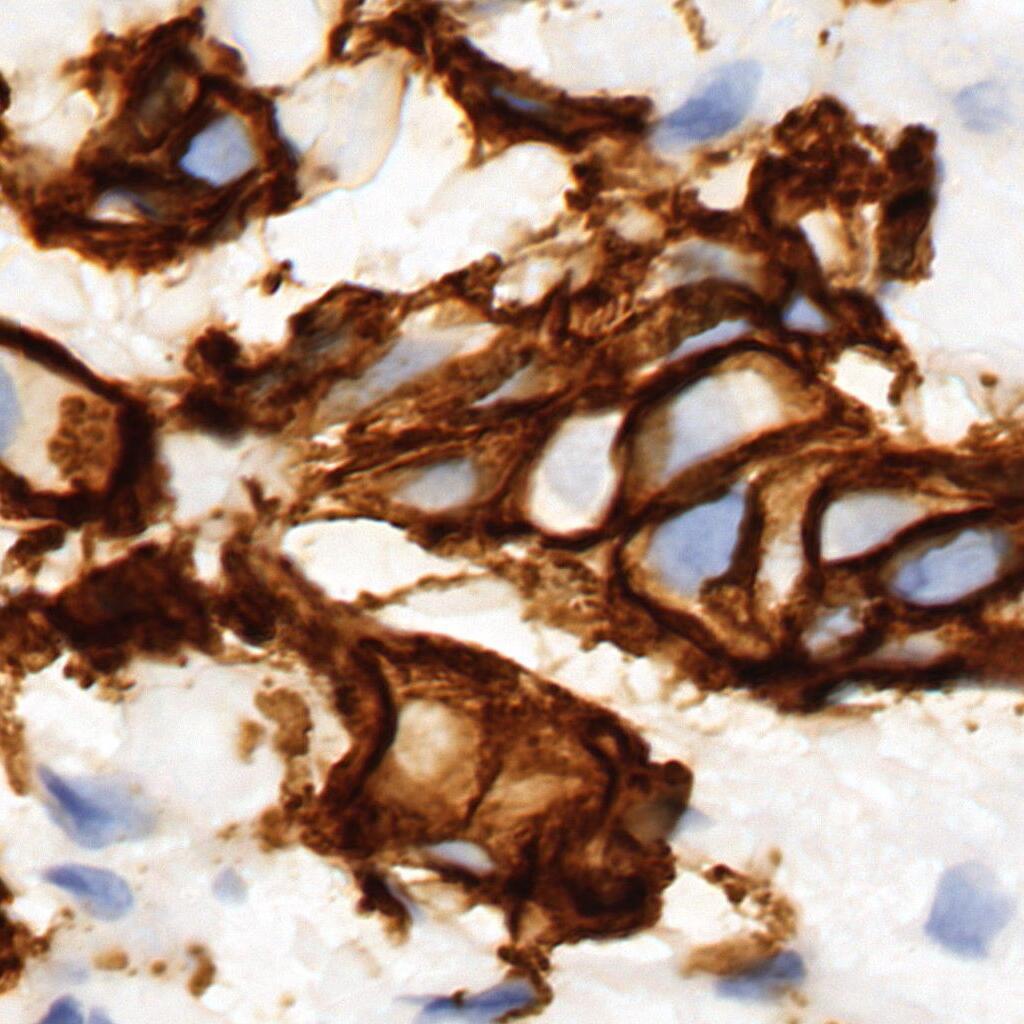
Breast carcinoma, HER2 immunostain.
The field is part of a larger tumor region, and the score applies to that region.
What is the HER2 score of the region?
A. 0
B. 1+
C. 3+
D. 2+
C. 3+